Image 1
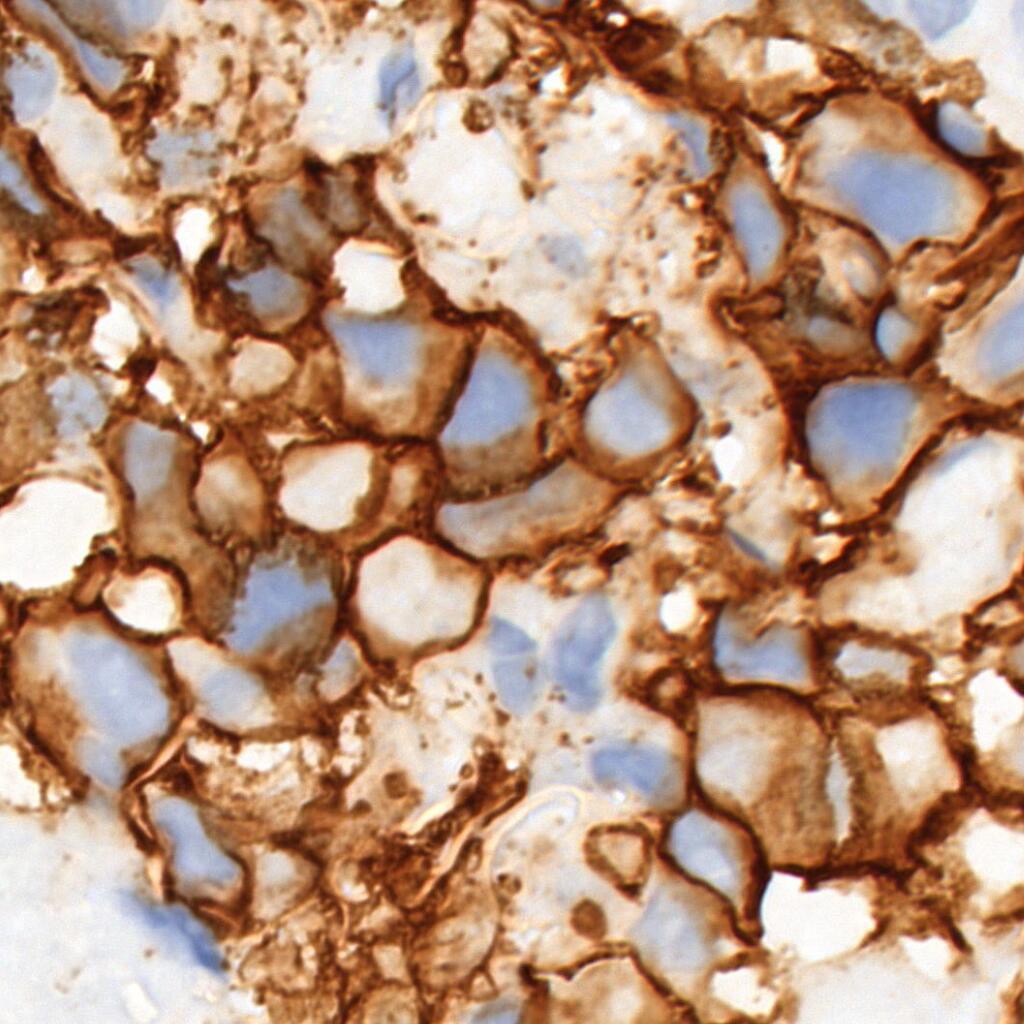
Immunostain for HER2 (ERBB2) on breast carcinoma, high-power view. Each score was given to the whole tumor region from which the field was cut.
The region scores 3+, a score defined as strong, complete circumferential membrane staining in more than 10% of tumor cells. The result is positive. One field does not decide a patient's score, which is read over all tumor cells in the specimen.
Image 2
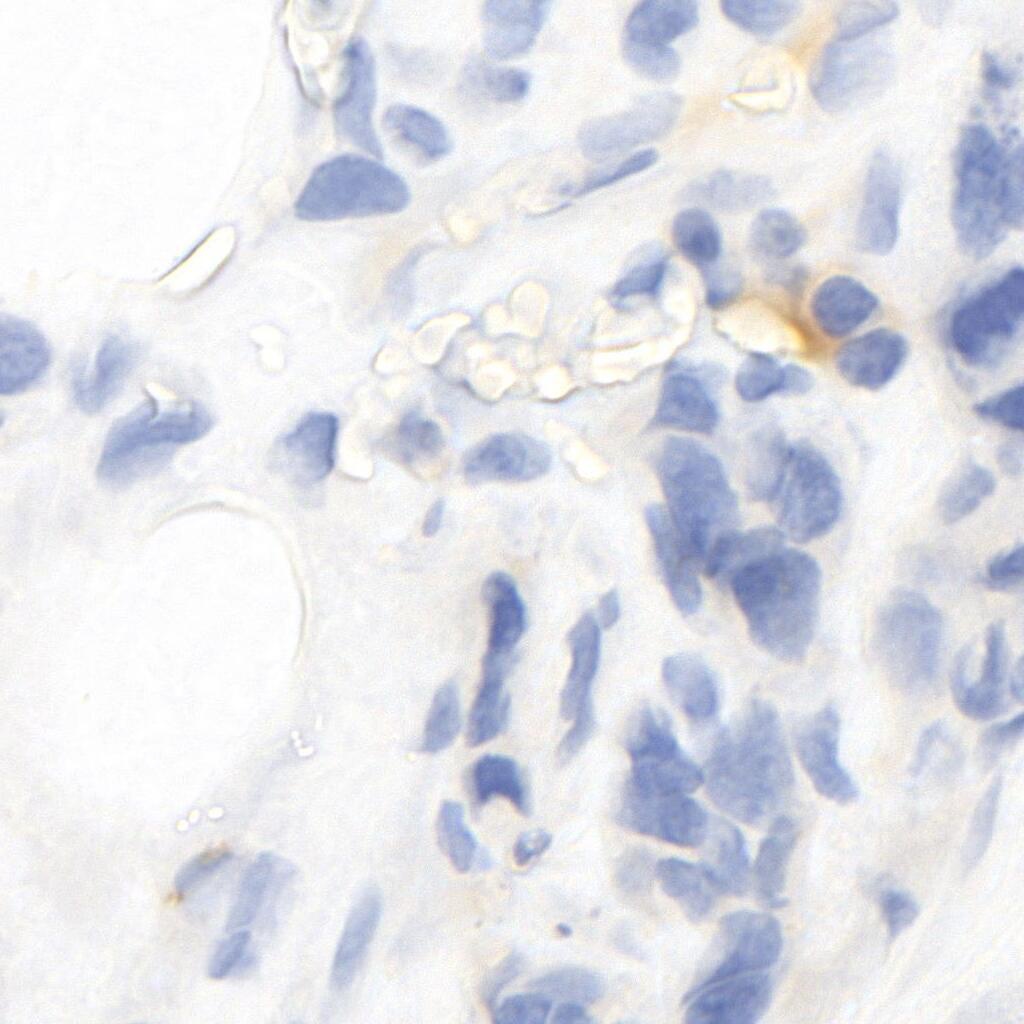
IHC score of the tumor region: 0 (negative).
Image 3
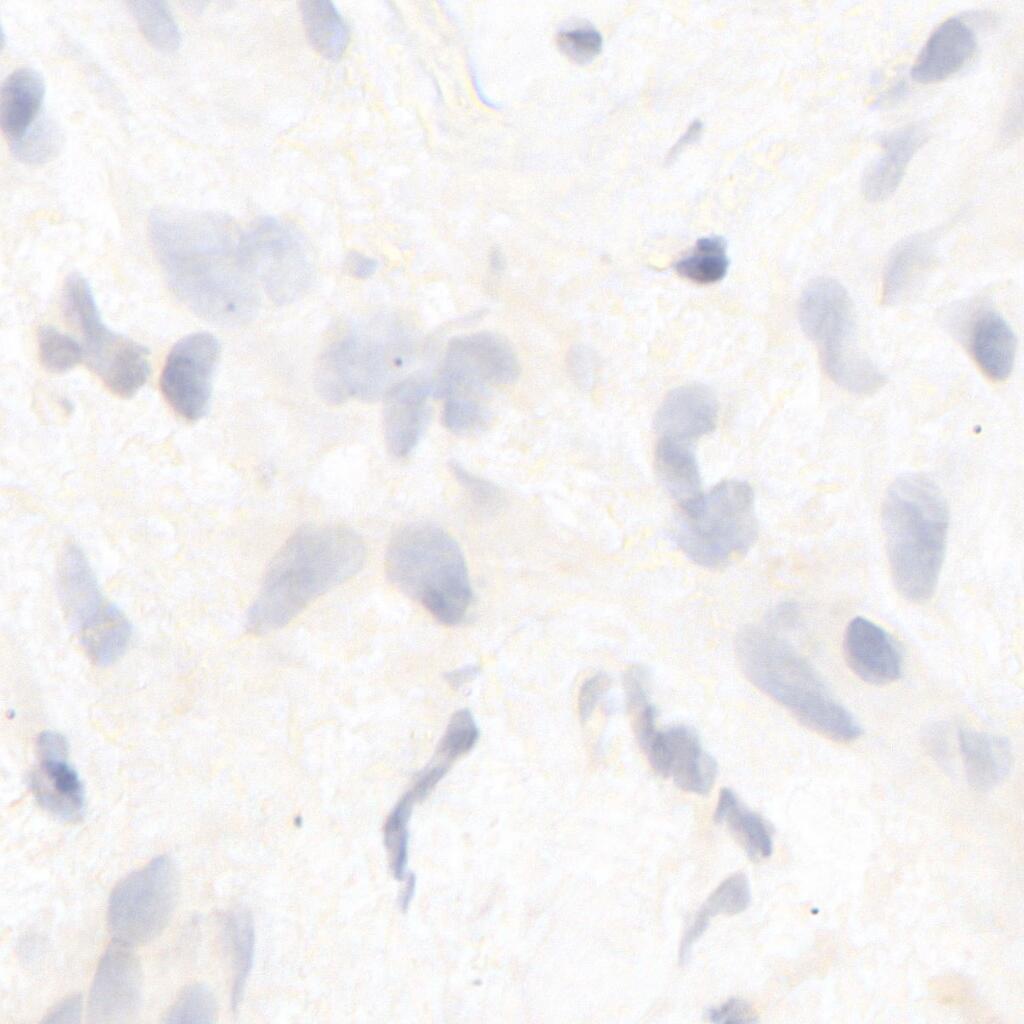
The region scores 0, which is negative.
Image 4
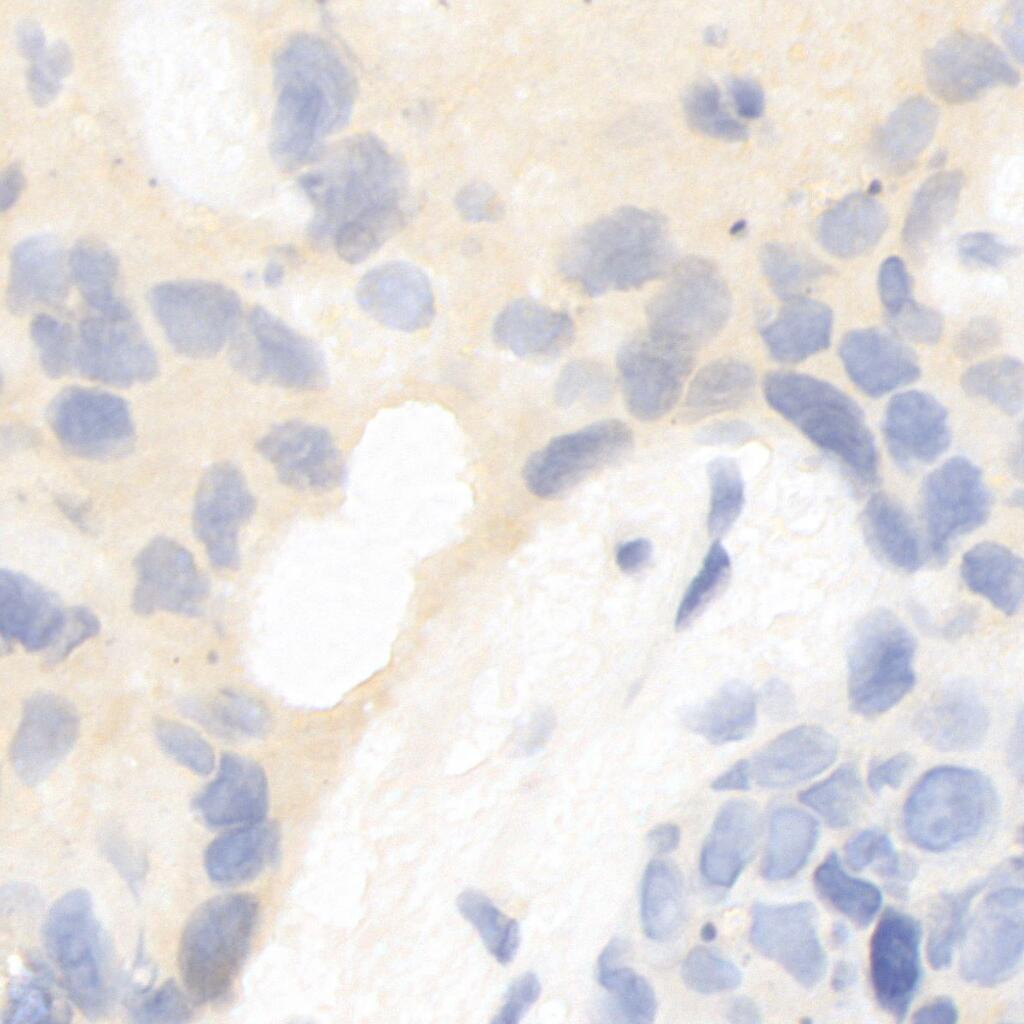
Region's HER2 IHC score: 0, negative.